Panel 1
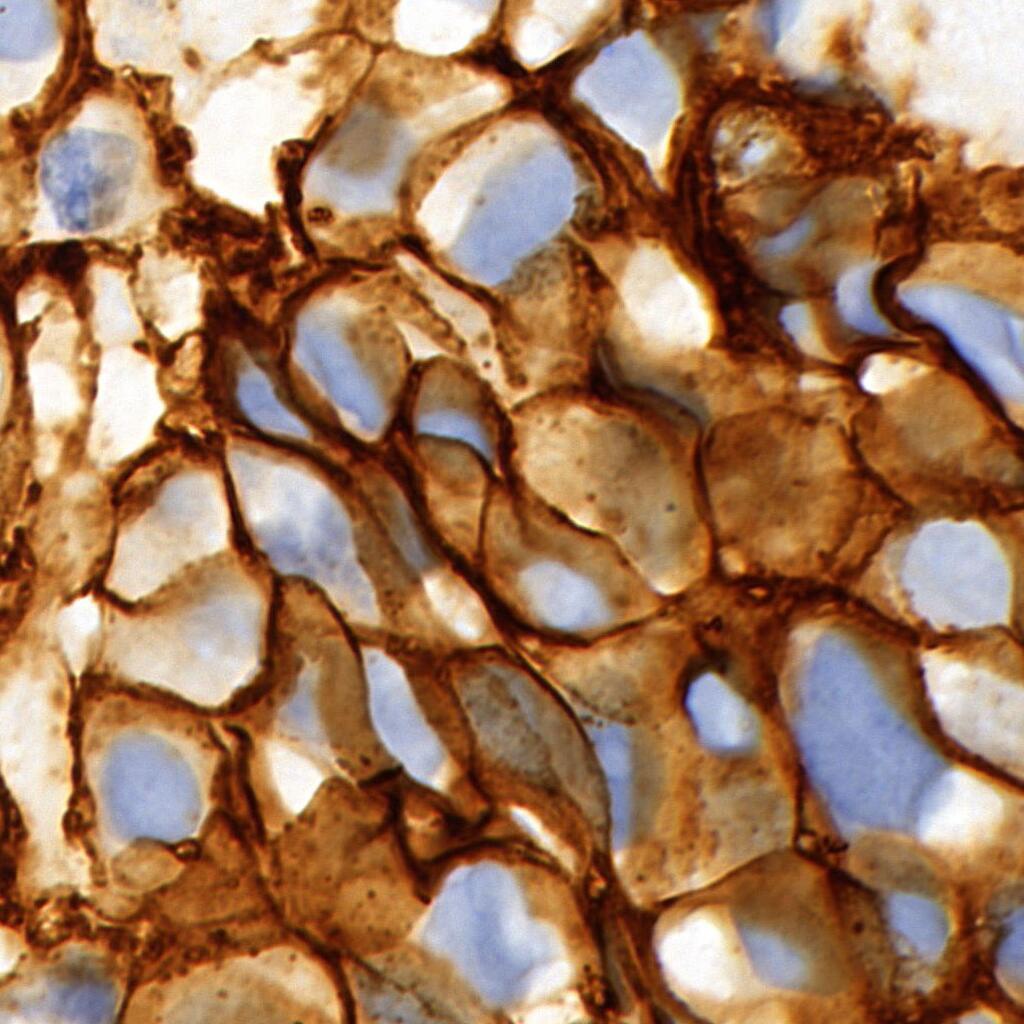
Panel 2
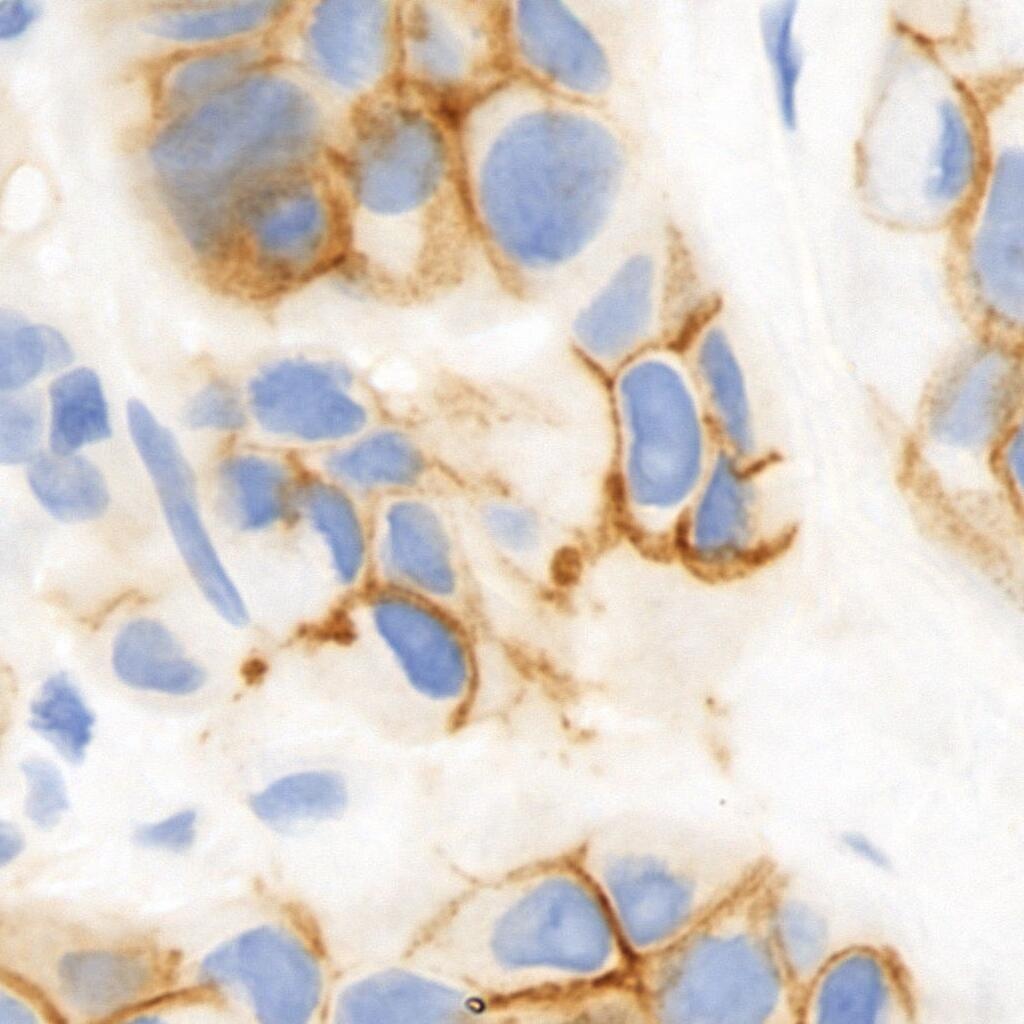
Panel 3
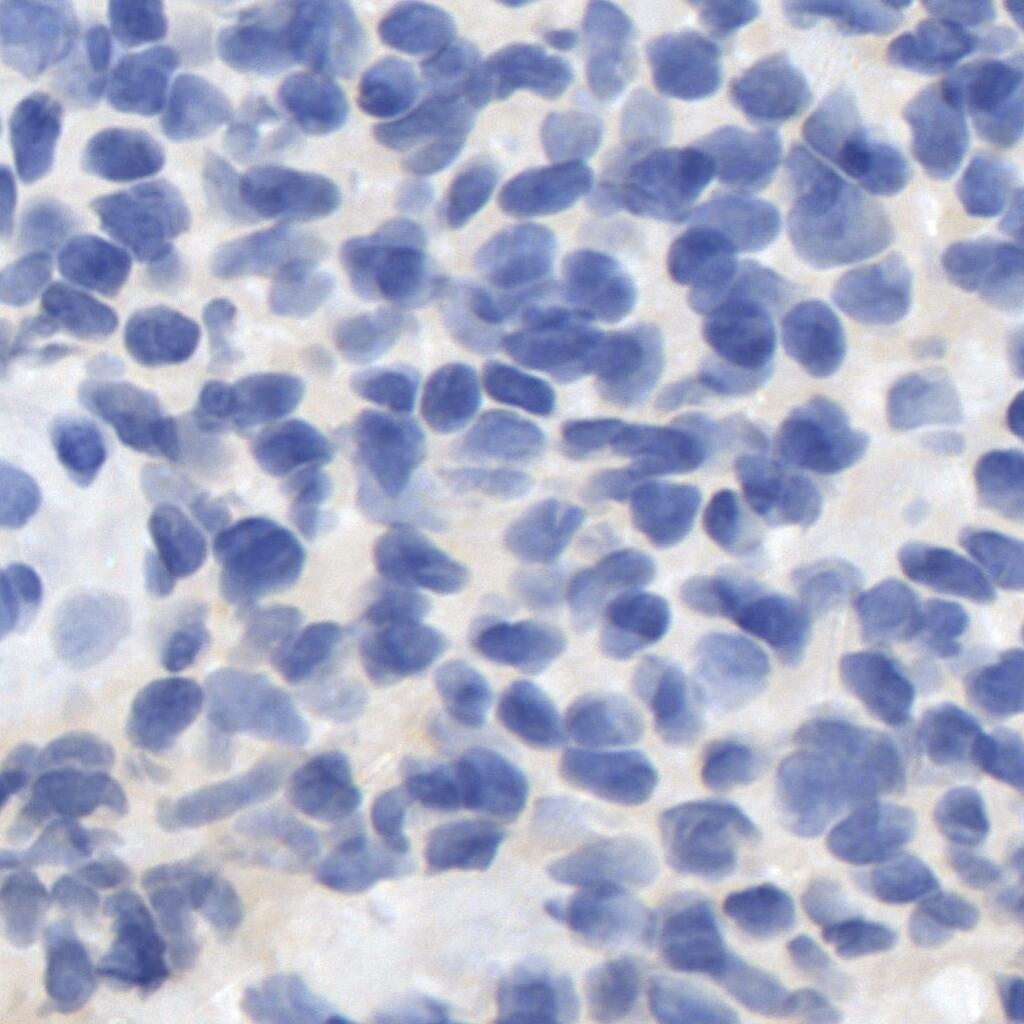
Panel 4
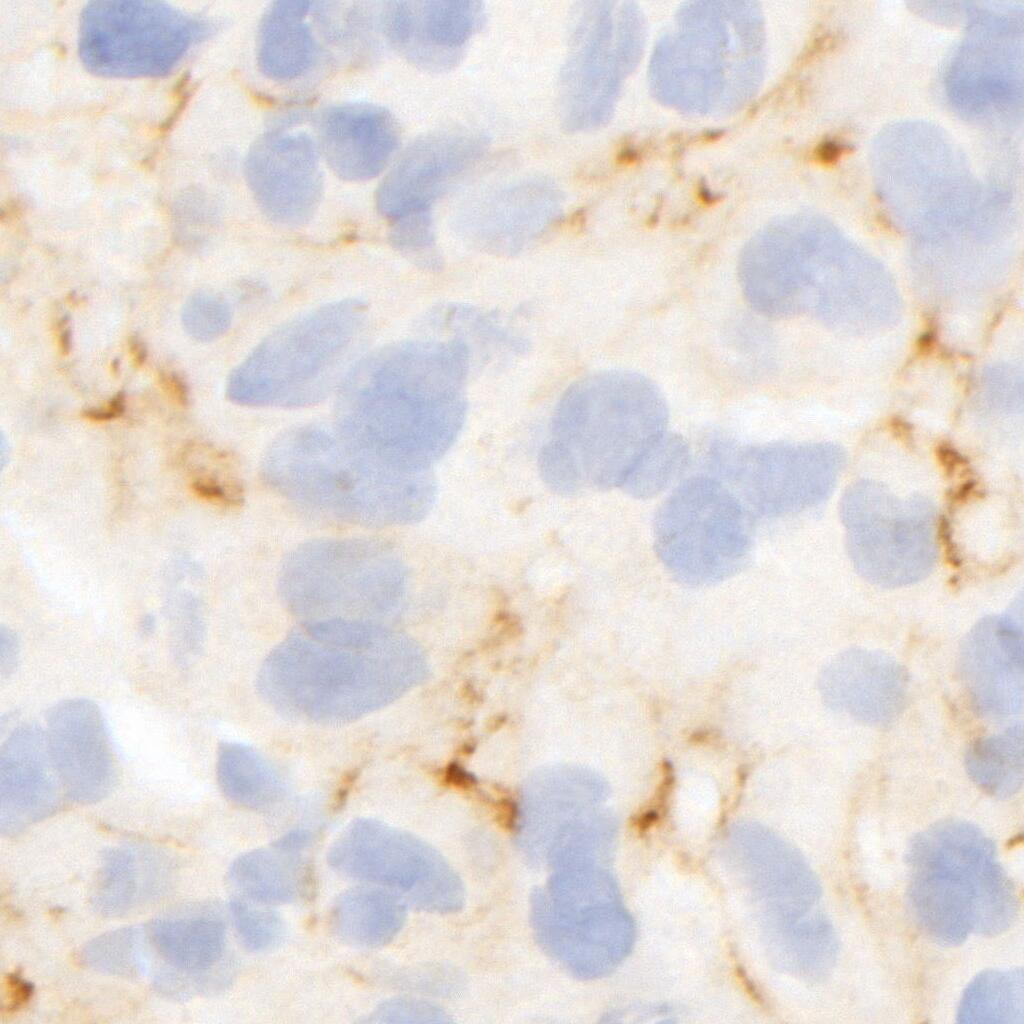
HER2 IHC of a breast tumor.
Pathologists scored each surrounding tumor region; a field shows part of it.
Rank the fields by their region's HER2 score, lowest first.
Panel 3 (0), Panel 4 (1+), Panel 2 (2+), Panel 1 (3+).
Panel 1: positive.
Panel 2: equivocal.
Panel 3: negative.
Panel 4: negative.